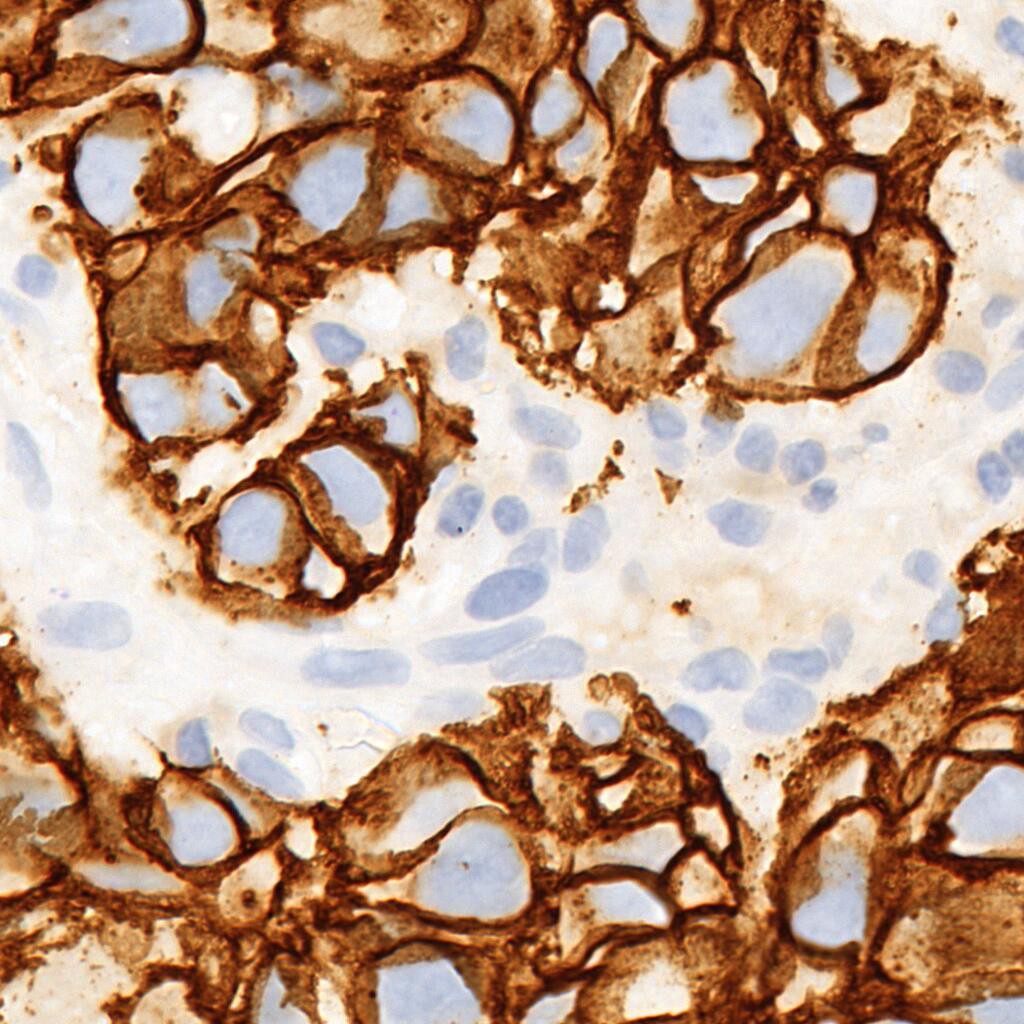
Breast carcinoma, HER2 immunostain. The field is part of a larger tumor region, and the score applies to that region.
HER2 score of the region: 3+, positive. This score means strong, complete circumferential membrane staining in more than 10% of tumor cells.